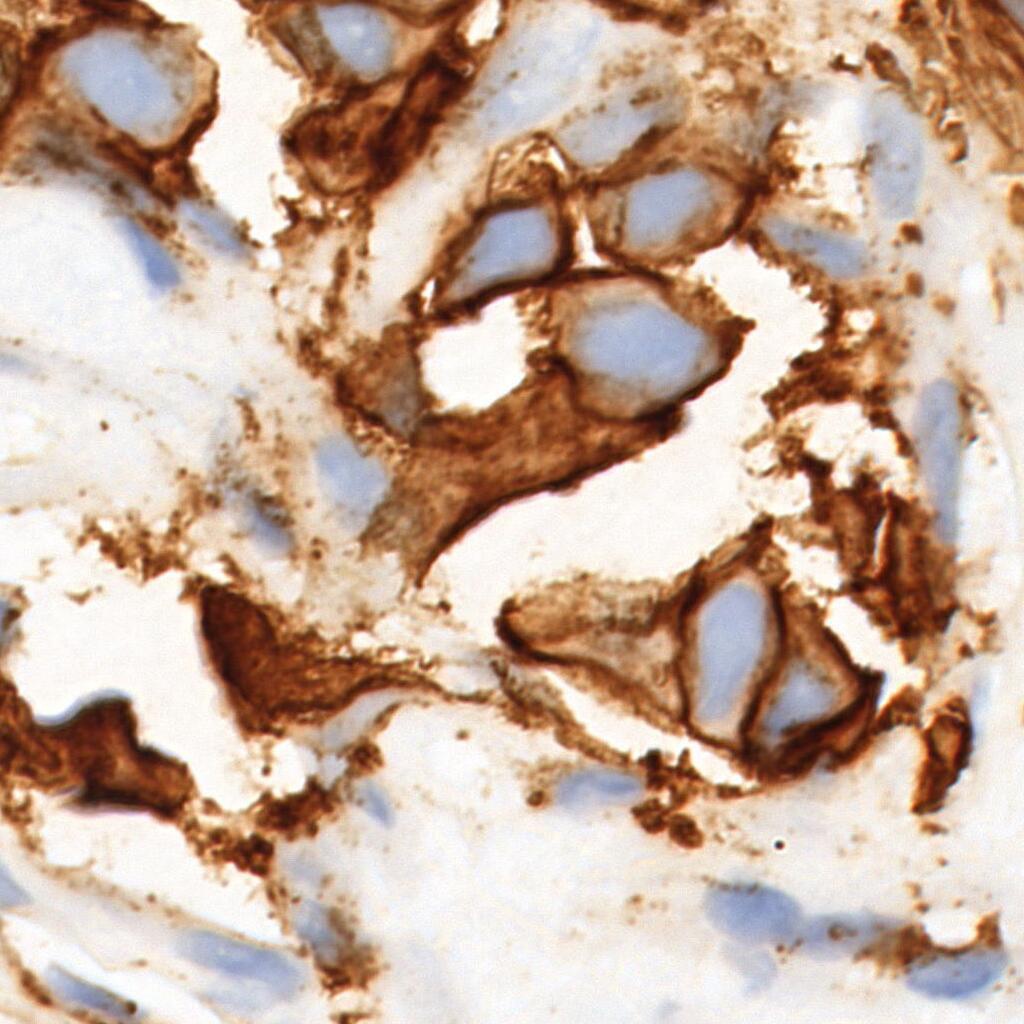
Breast carcinoma, HER2 immunostain.
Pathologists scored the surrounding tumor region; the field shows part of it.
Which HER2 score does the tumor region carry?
Region's HER2 IHC score: 3+ (positive).